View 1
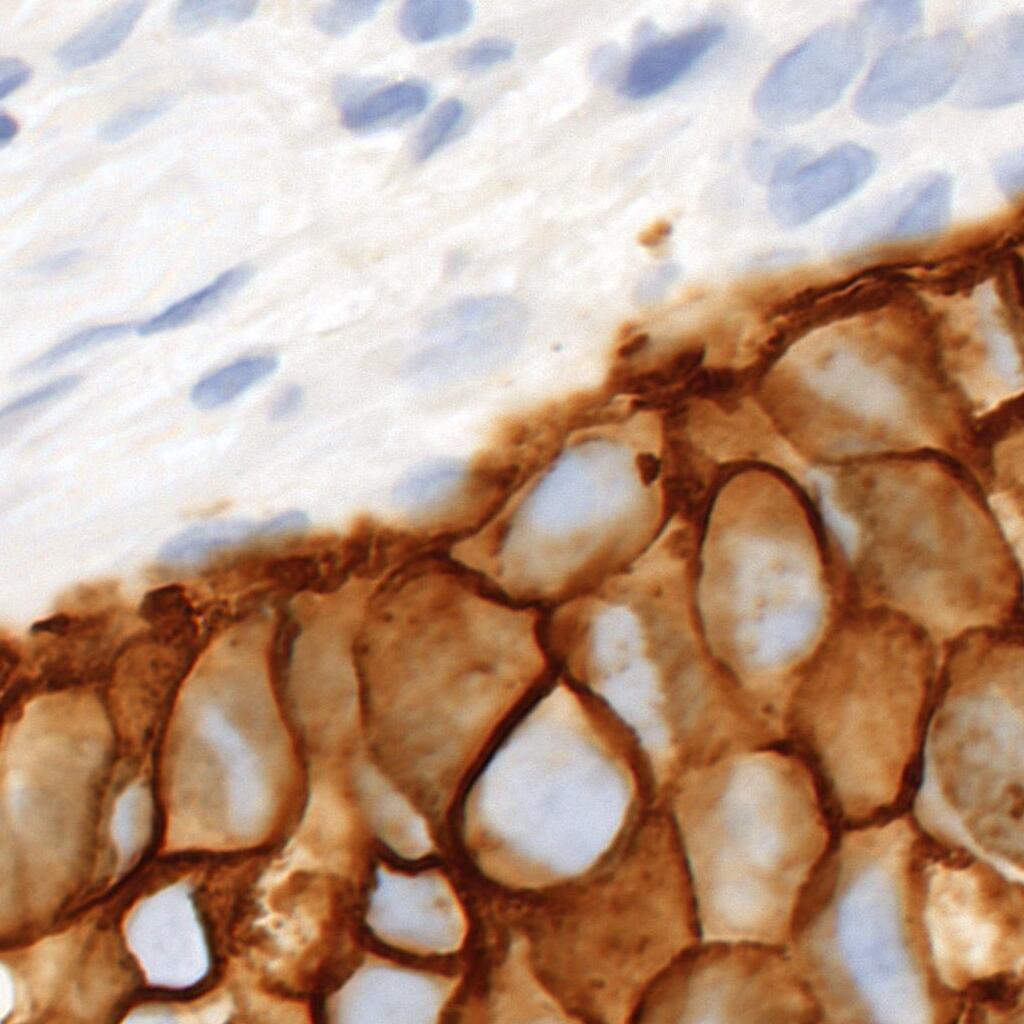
Breast cancer tissue stained for HER2.
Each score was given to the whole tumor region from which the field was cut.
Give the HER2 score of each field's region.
HER2 score of the region: 3+, positive. This score means strong, complete circumferential membrane staining in more than 10% of tumor cells. One field does not decide a patient's score, which is read over all tumor cells in the specimen.
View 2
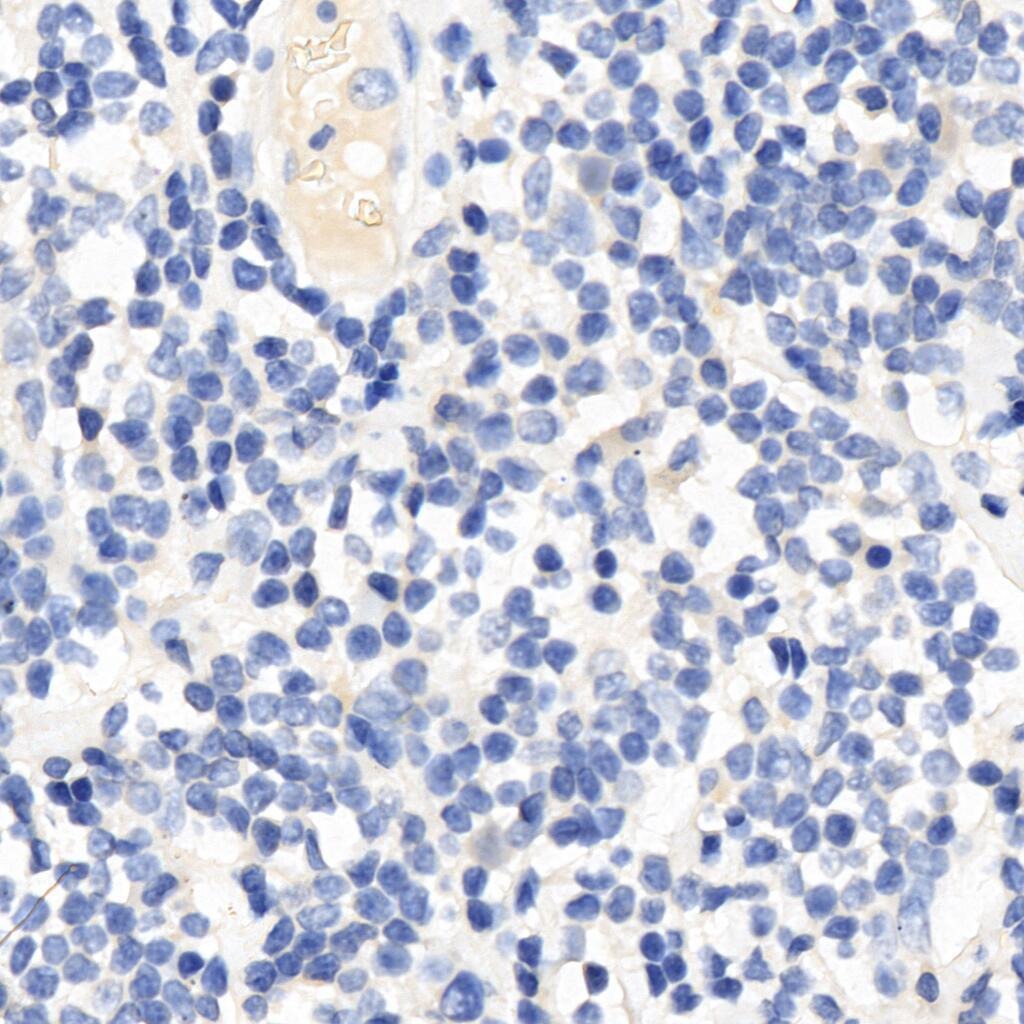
HER2 score of the region: 0 (negative).
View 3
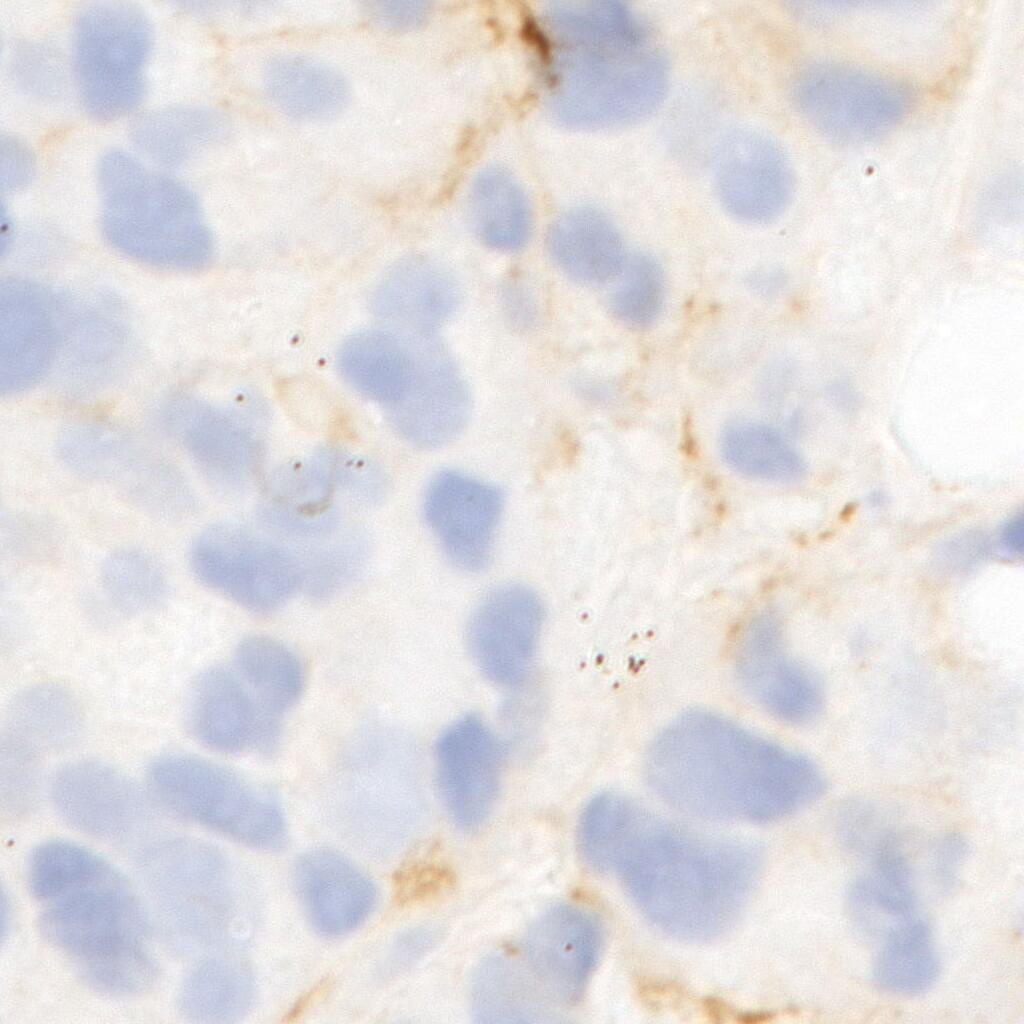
IHC score of the tumor region: 1+, negative. This score means faint or weak, incomplete membrane staining.